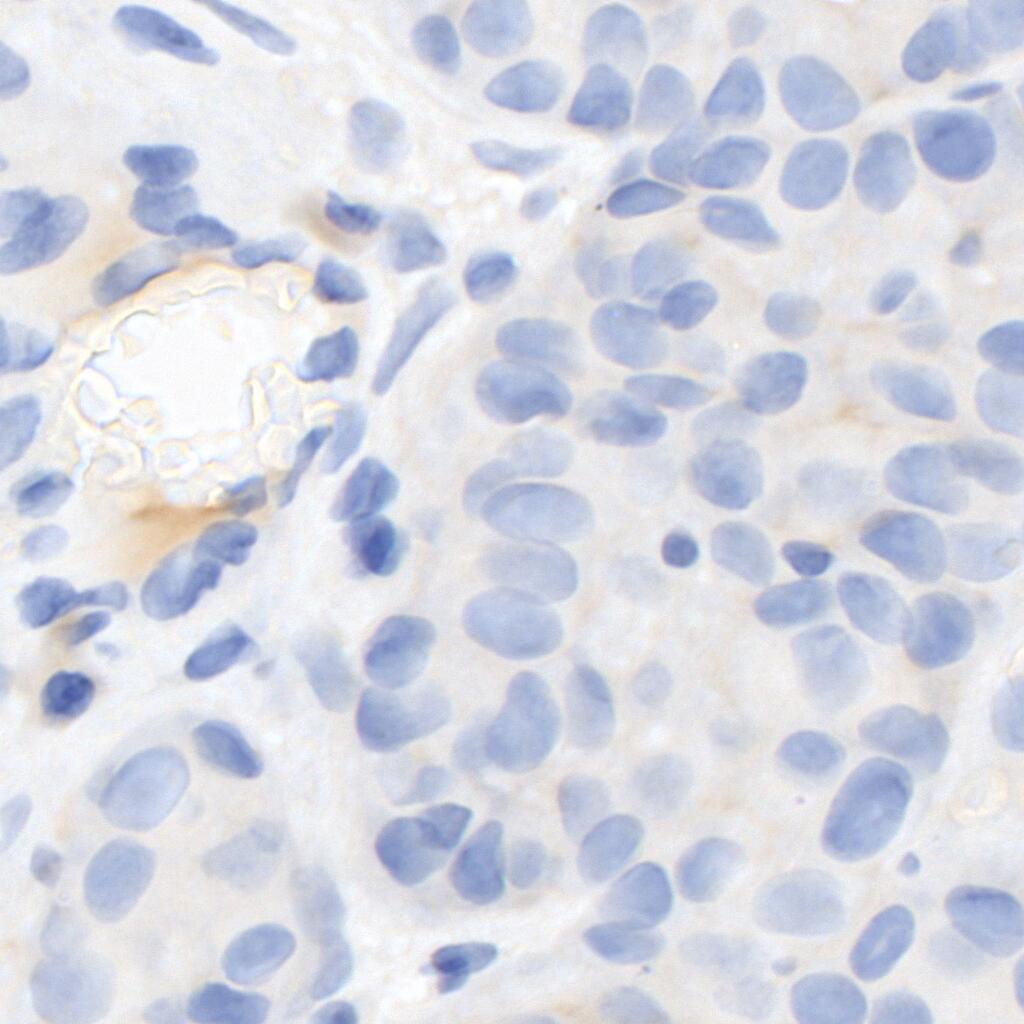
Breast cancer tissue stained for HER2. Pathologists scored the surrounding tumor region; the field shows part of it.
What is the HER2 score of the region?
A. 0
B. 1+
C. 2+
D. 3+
A. 0